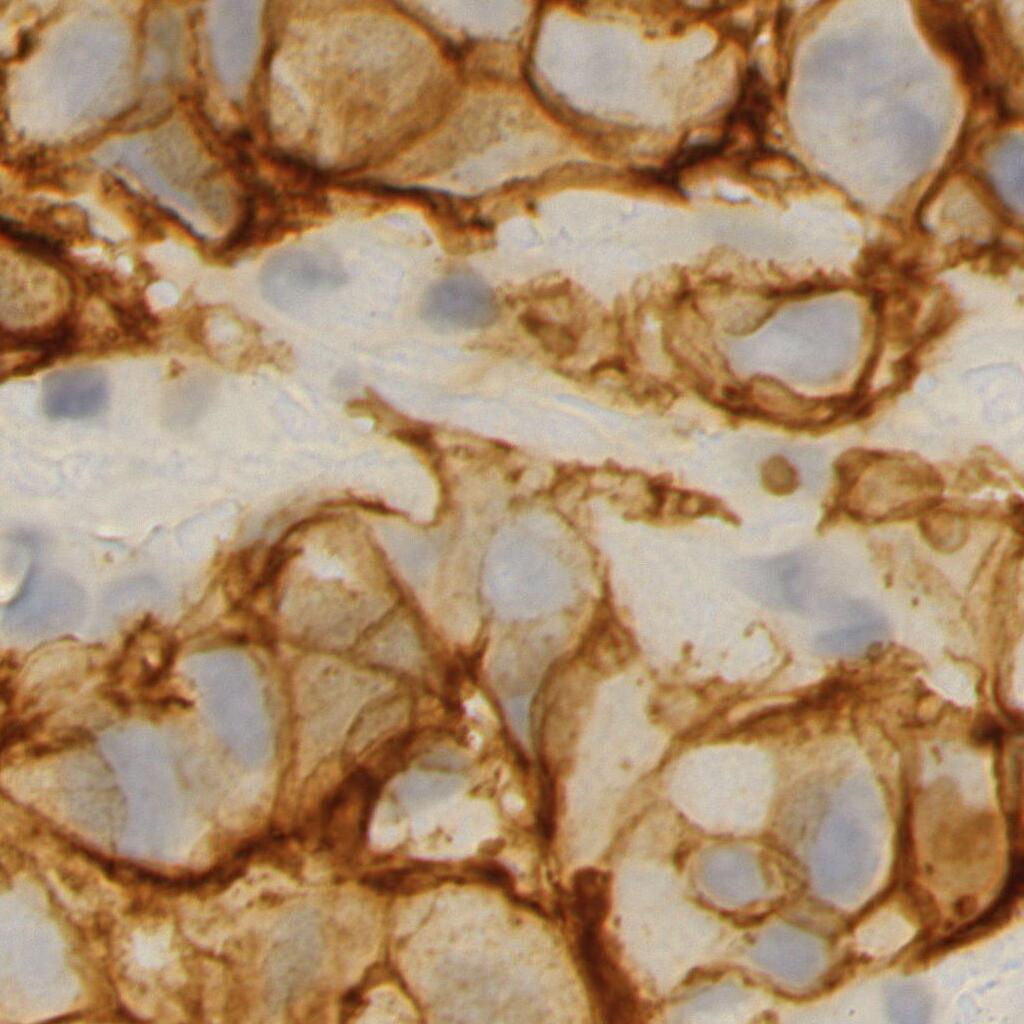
HER2 immunohistochemistry of breast cancer at high magnification.
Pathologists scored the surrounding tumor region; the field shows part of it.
HER2 score of the region: 3+
Interpretation: positive